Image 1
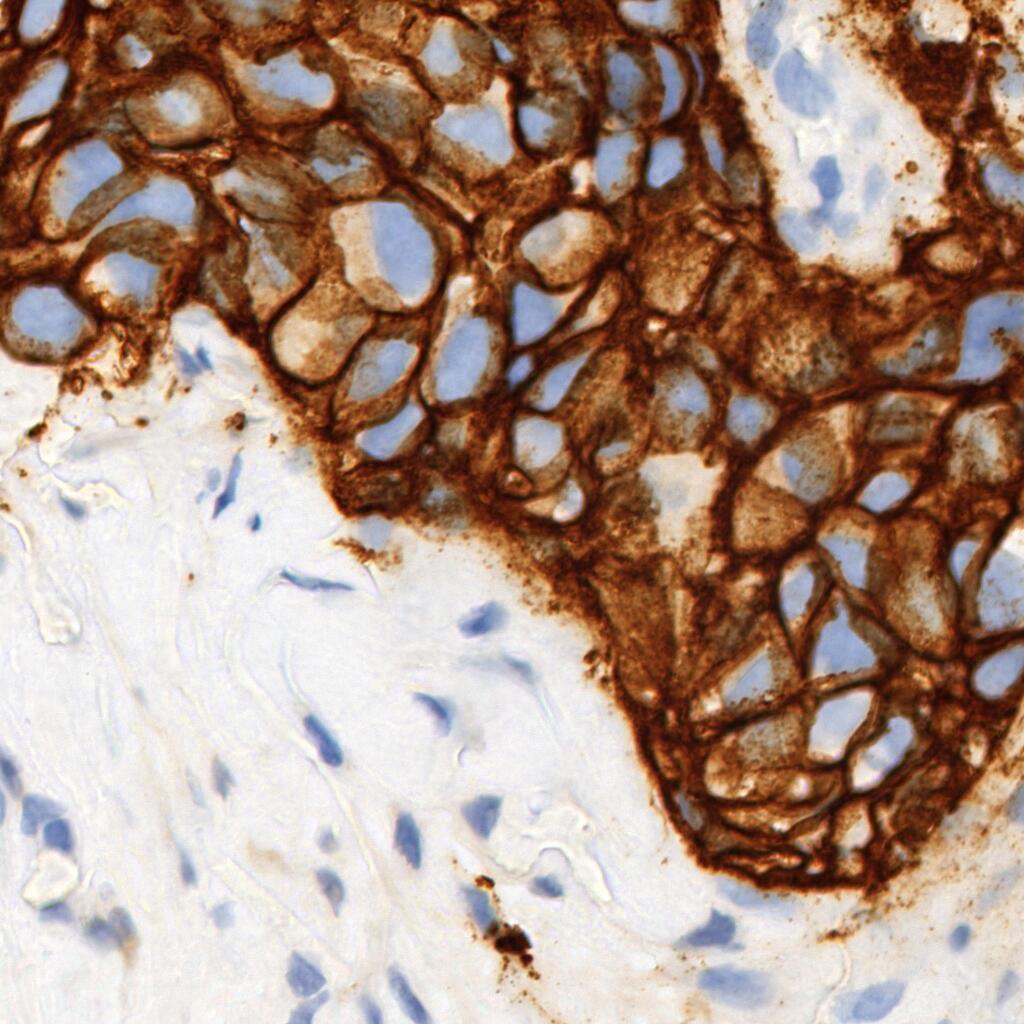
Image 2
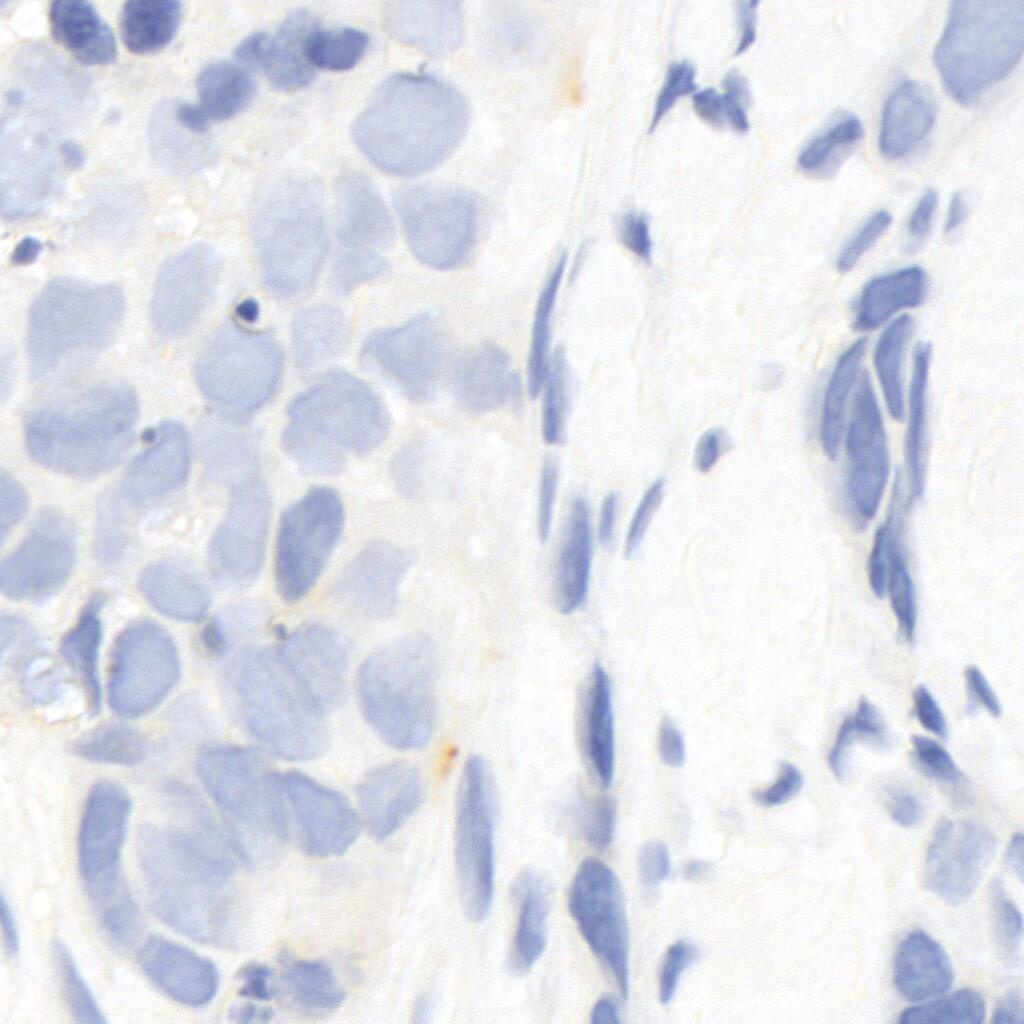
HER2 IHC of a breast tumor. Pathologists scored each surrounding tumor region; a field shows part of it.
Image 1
{"region_her2_ihc_score": "3+", "interpretation": "positive"}
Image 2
{"region_her2_score": "0", "interpretation": "negative"}